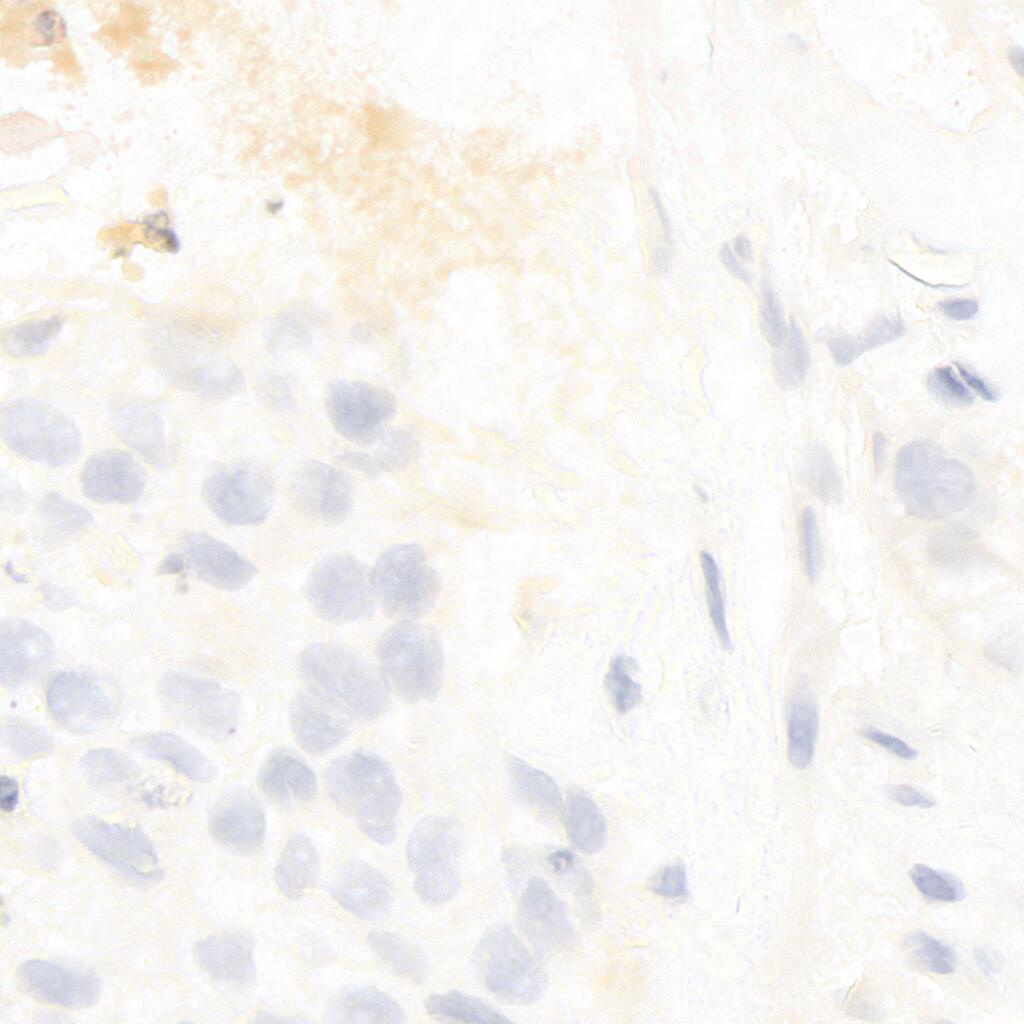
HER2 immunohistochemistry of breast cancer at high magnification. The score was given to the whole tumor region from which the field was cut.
The region scores 0, which is negative.